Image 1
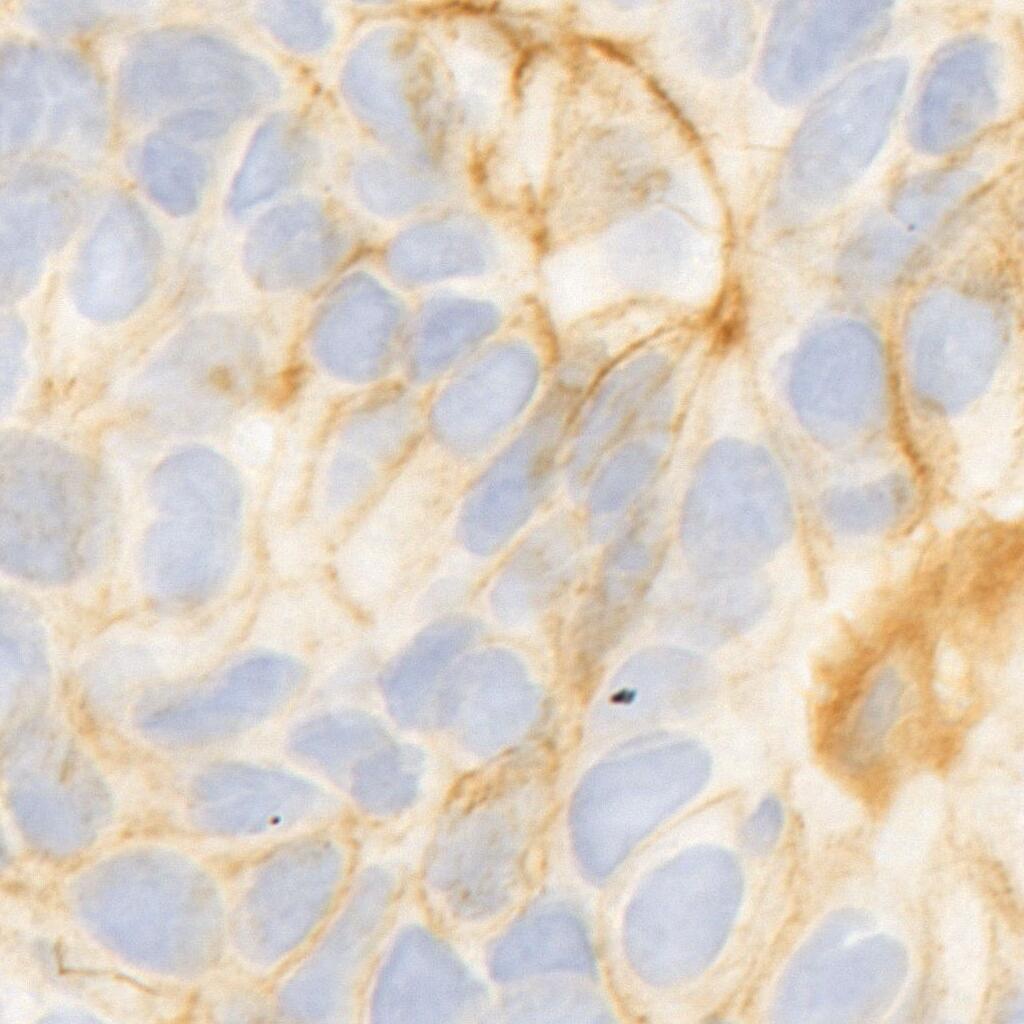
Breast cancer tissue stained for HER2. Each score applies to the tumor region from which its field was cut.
The region is negative for HER2 by immunohistochemistry (score 1+).
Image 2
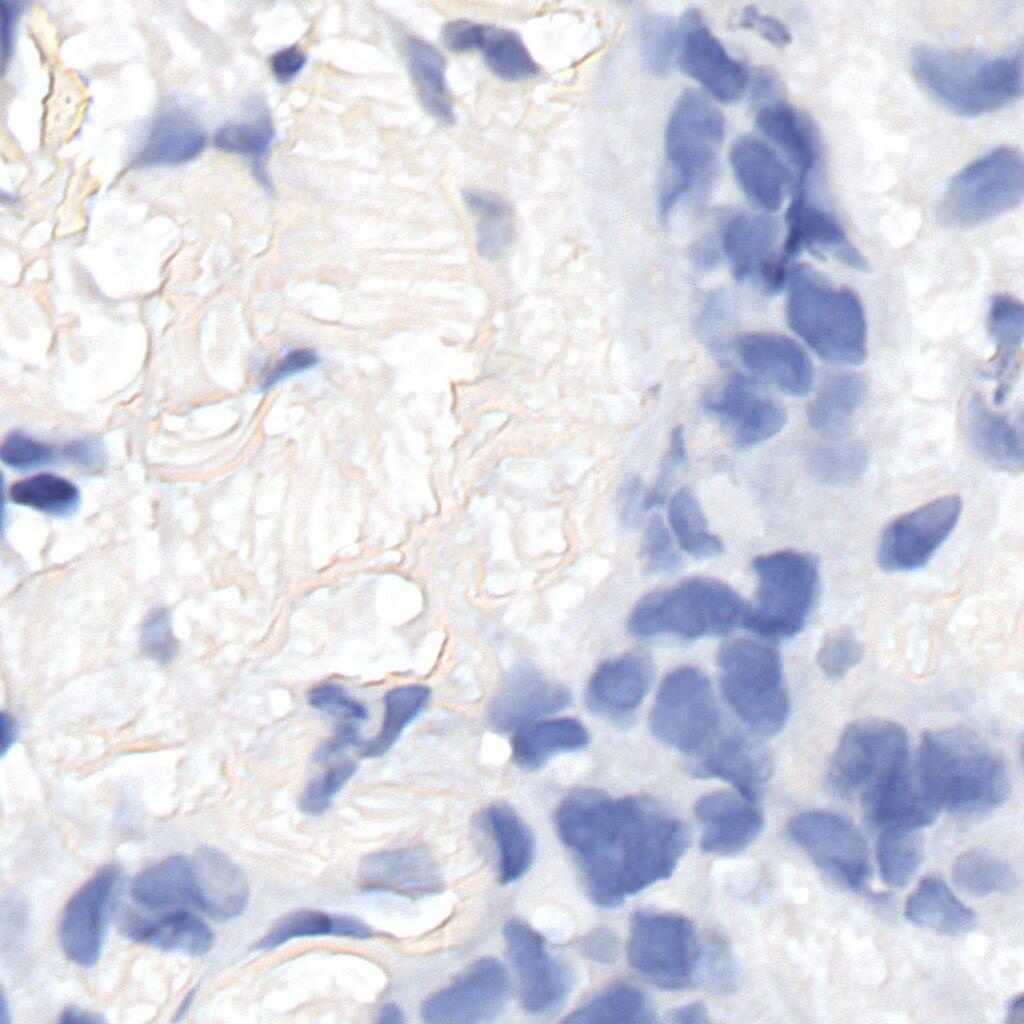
The region scores 0, which is negative.
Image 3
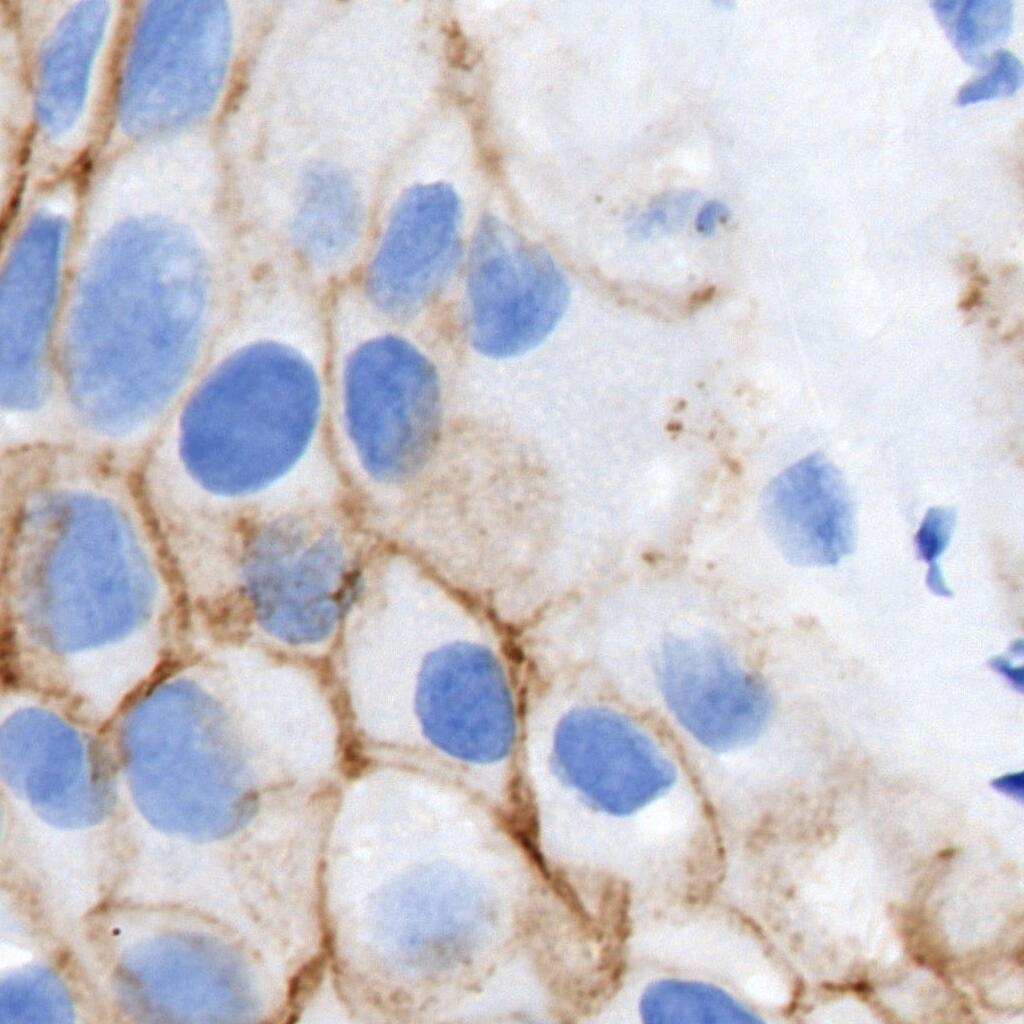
The region is equivocal for HER2 by immunohistochemistry (score 2+).
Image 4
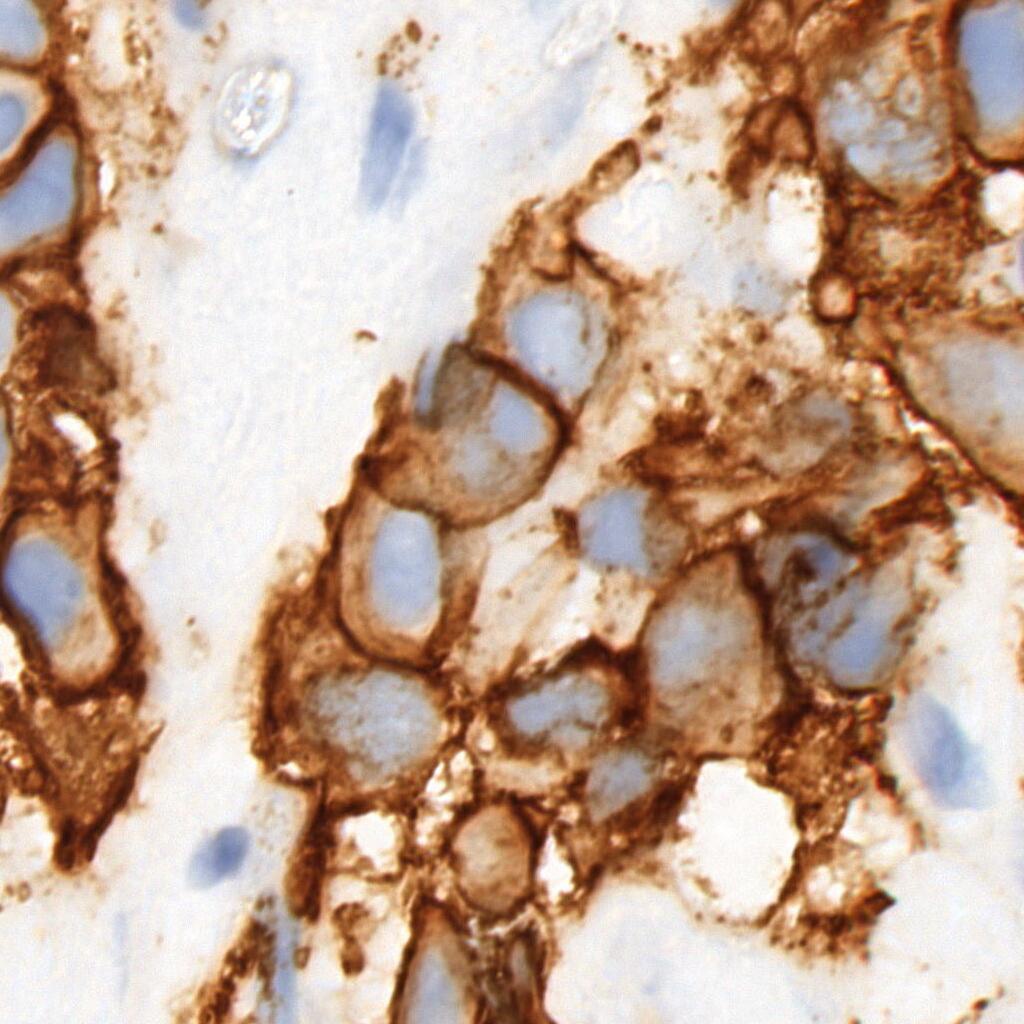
Region's HER2 IHC score: 3+, positive. This score means strong, complete circumferential membrane staining in more than 10% of tumor cells.